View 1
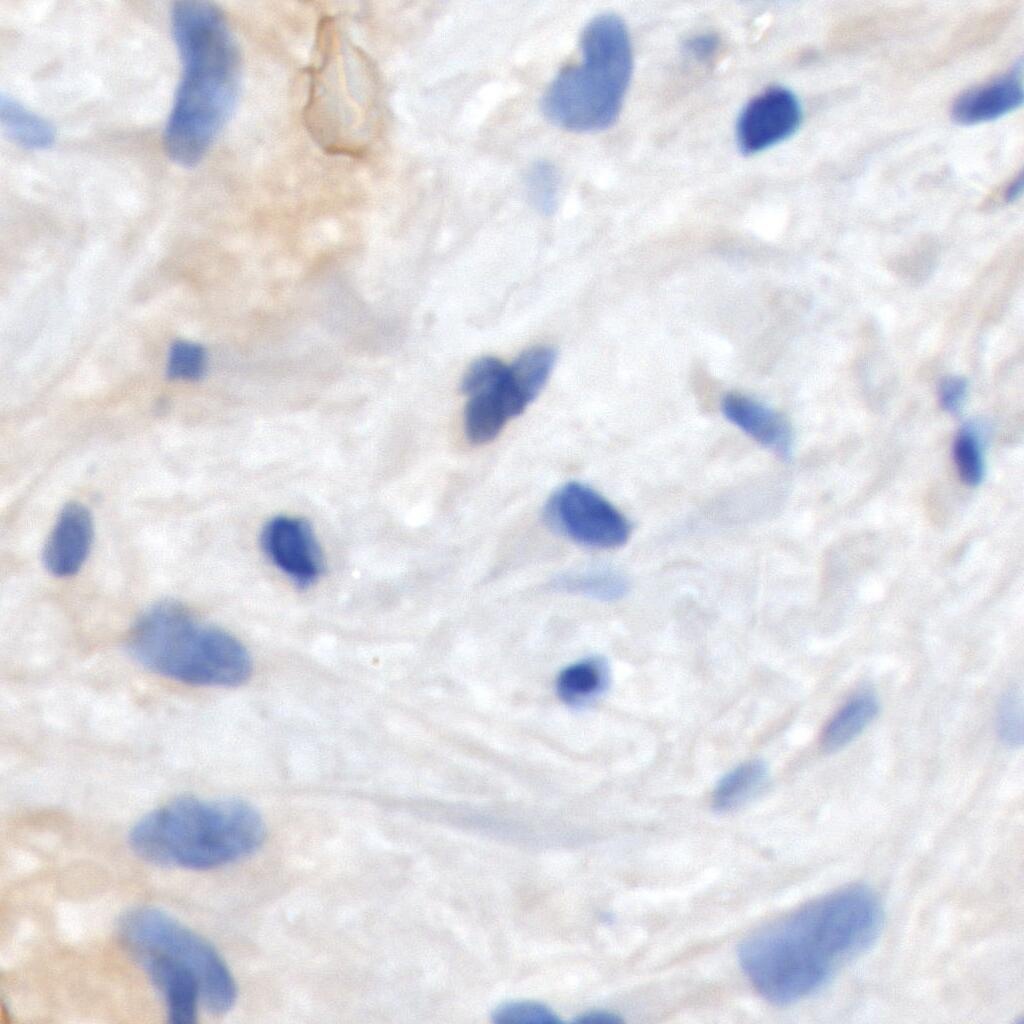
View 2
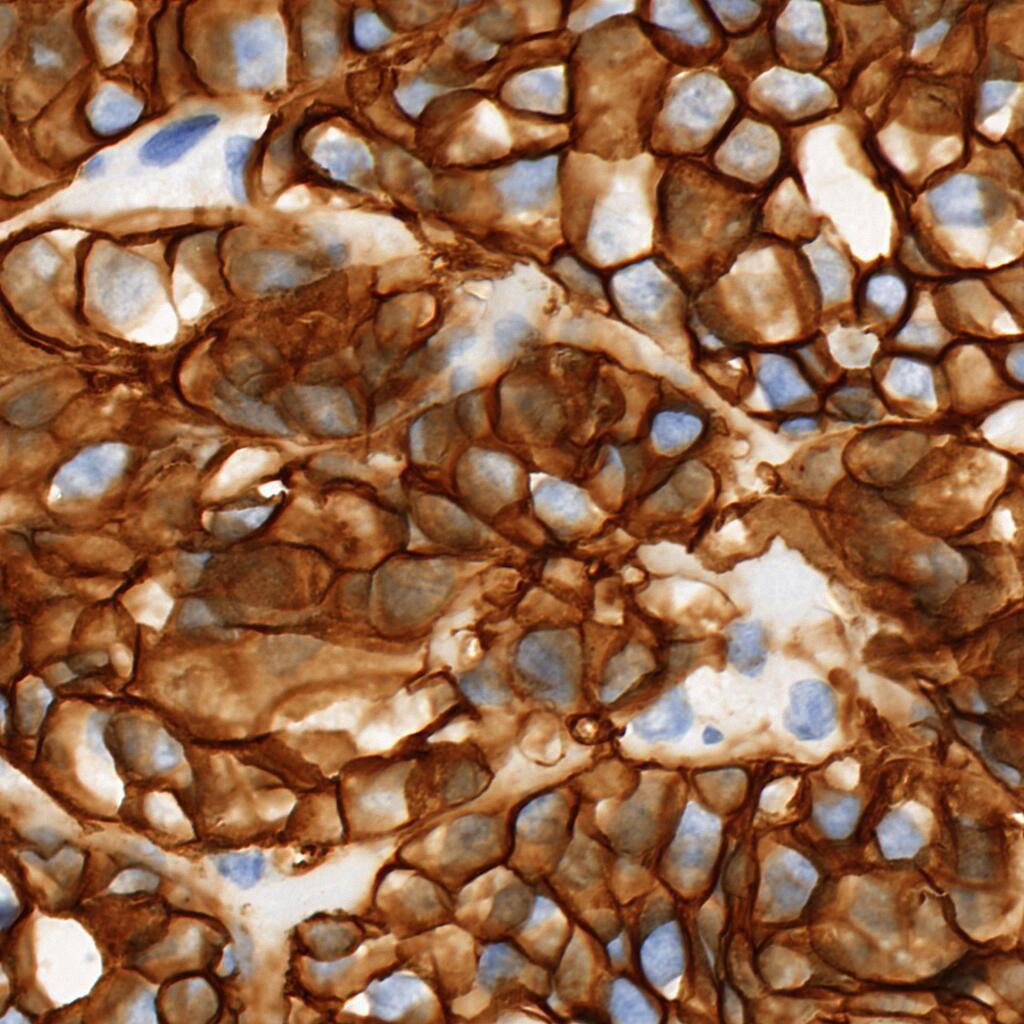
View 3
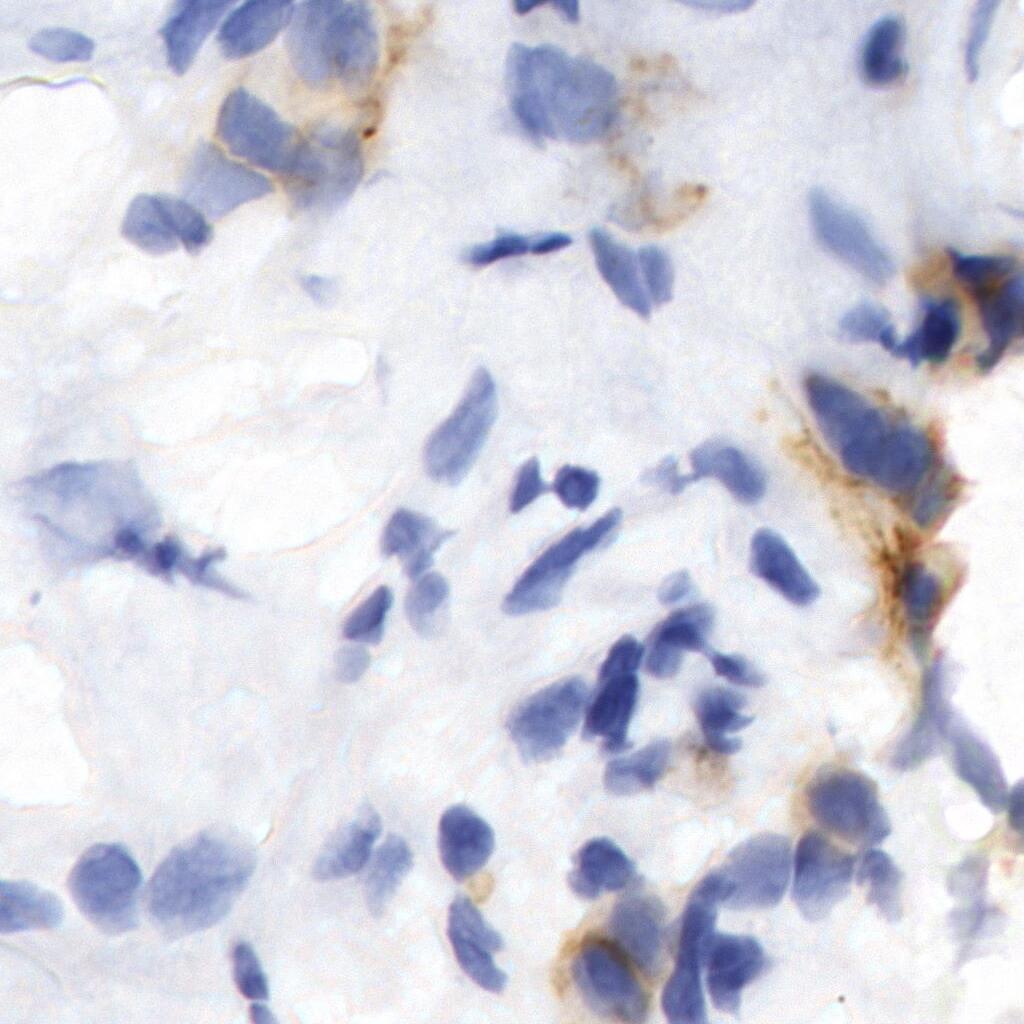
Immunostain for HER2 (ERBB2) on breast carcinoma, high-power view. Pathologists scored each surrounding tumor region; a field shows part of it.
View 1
{"region_her2_score": "0", "interpretation": "negative"}
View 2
{"region_her2_score": "3+", "interpretation": "positive"}
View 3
{"region_her2_score": "1+", "interpretation": "negative"}